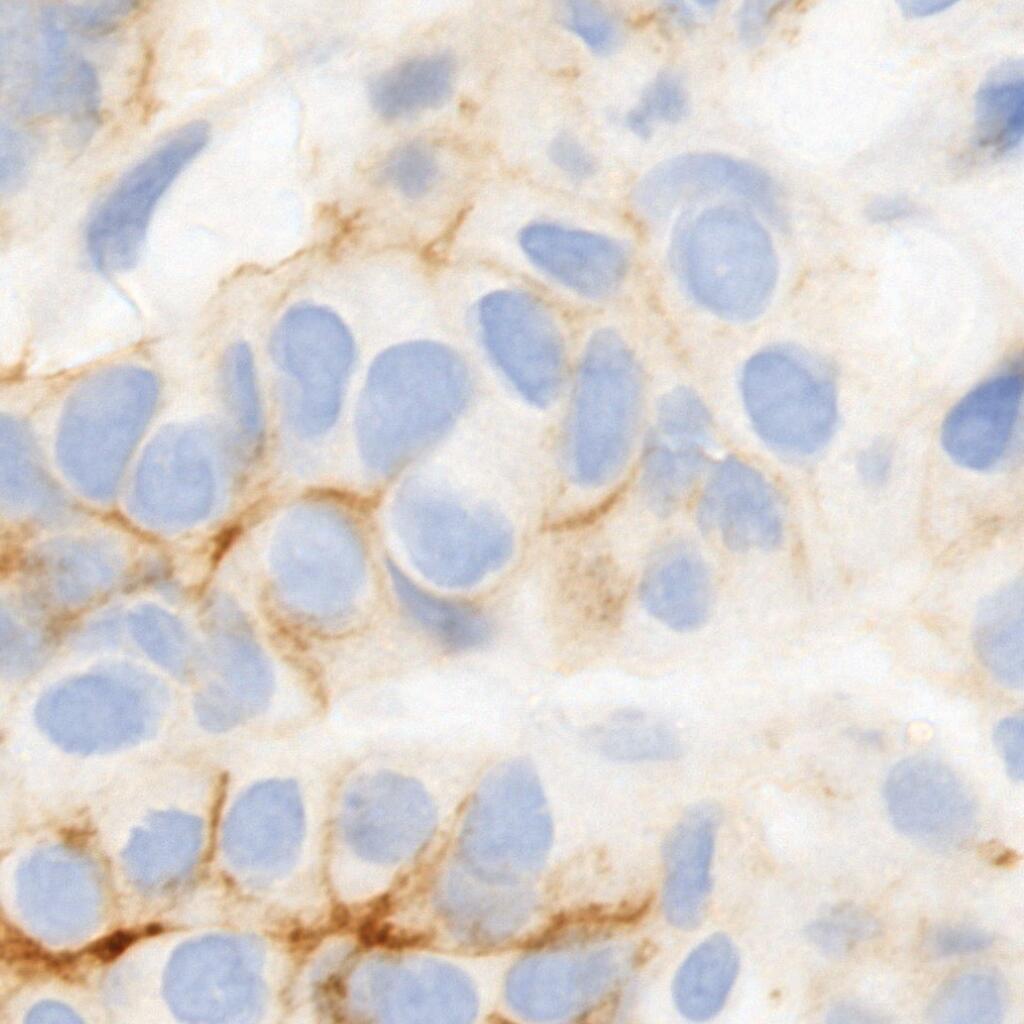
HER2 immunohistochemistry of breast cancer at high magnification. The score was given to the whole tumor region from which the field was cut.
HER2 score of the region: 1+, negative.